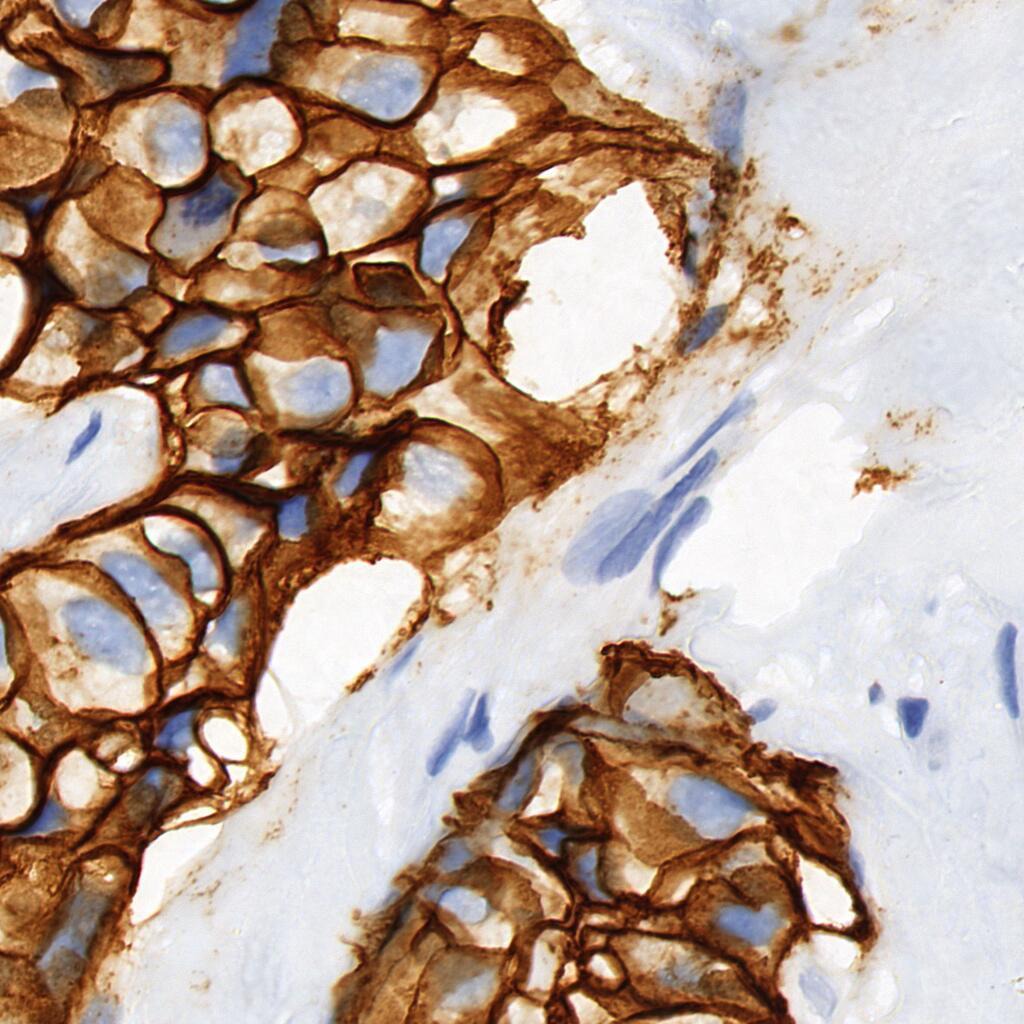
Breast cancer tissue stained for HER2.
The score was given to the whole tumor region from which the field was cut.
The region scores 3+, a score defined as intense, complete circumferential membrane staining in over 10% of tumor cells. The result is positive.